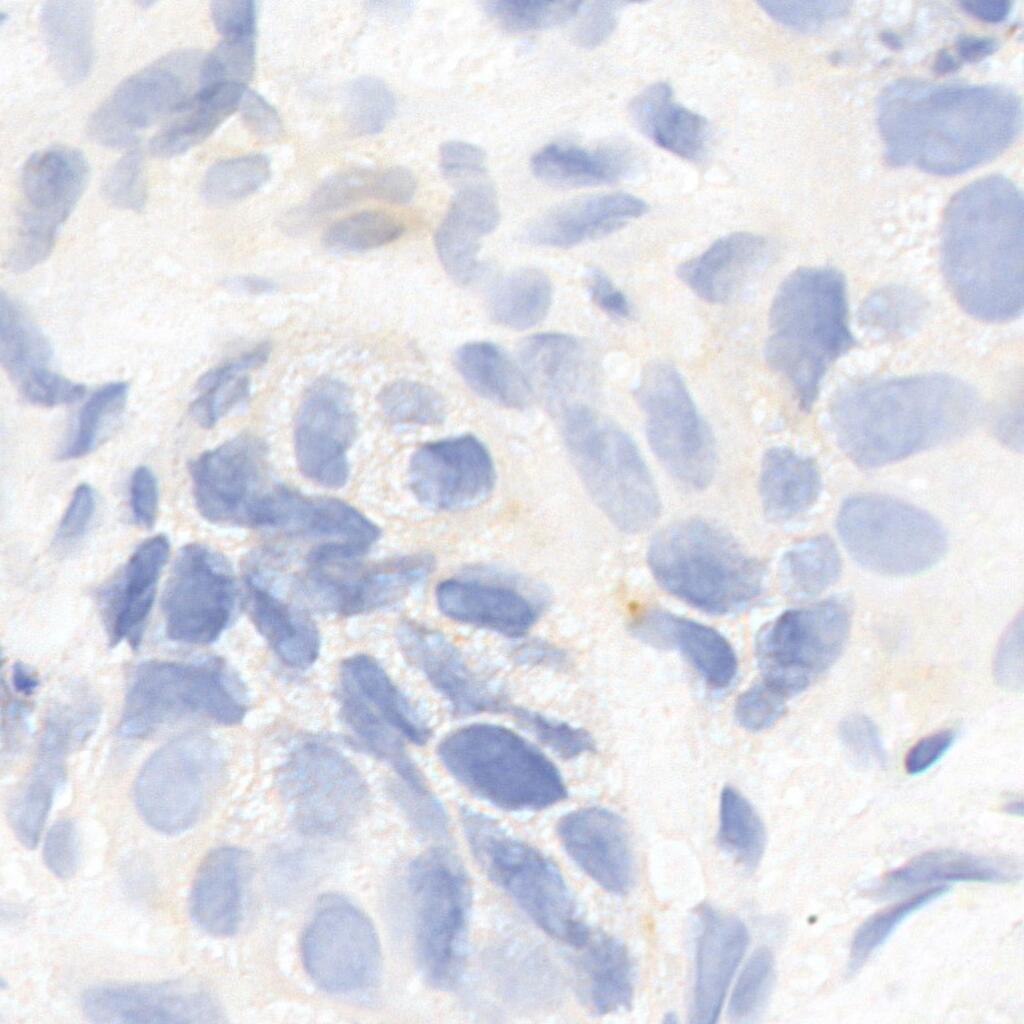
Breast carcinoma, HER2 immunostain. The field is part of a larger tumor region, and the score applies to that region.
Region's HER2 IHC score: 0
Interpretation: negative